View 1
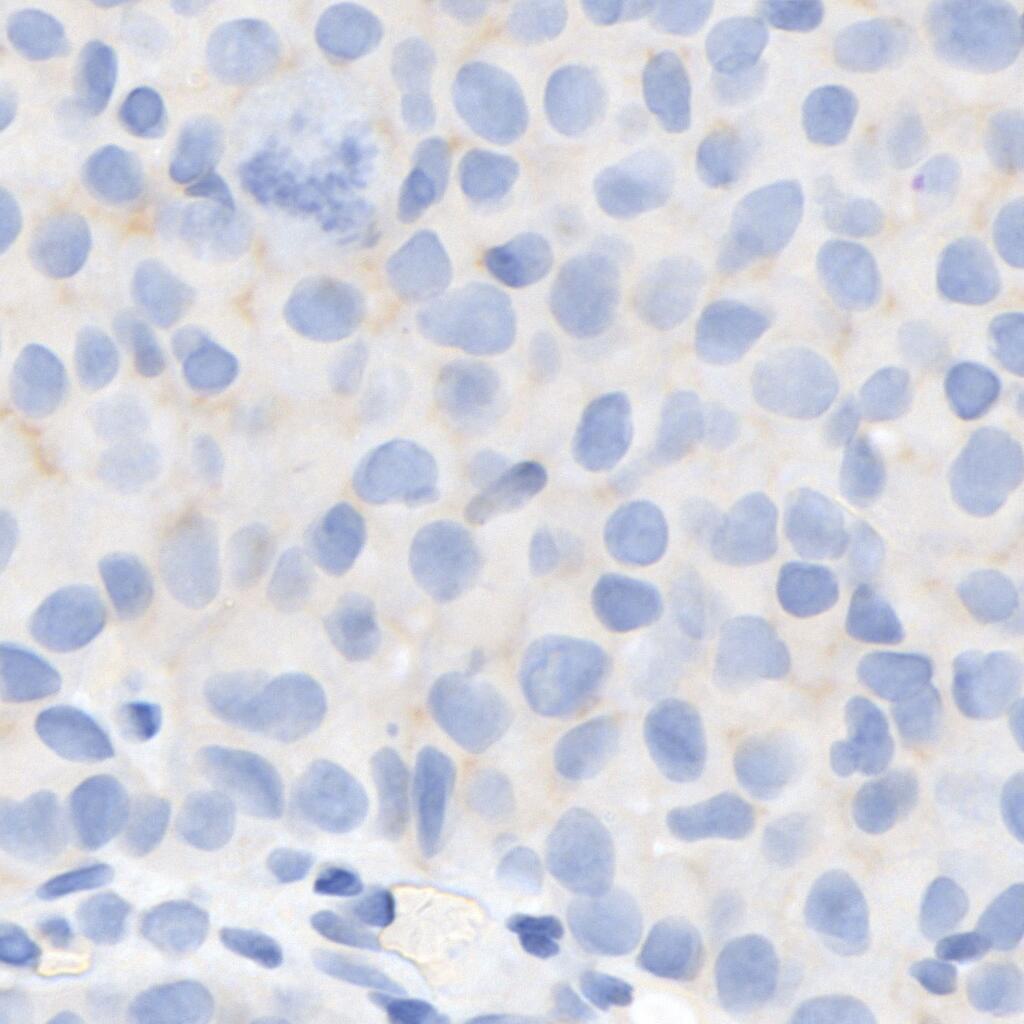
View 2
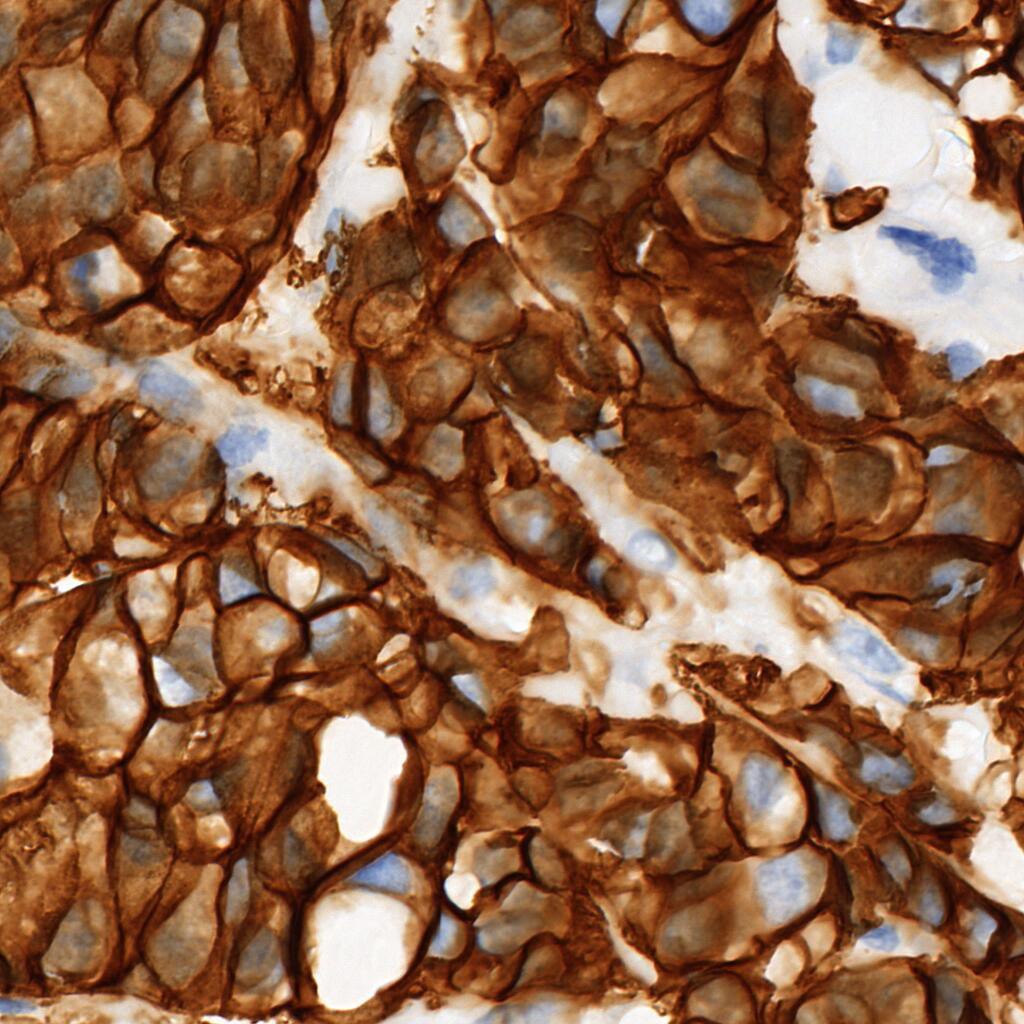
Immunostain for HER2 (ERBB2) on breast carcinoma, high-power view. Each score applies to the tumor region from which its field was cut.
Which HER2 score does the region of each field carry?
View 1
Region's HER2 IHC score: 0, negative.
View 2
The region scores 3+, a score defined as strong, complete circumferential membrane staining in more than 10% of tumor cells. The result is positive.